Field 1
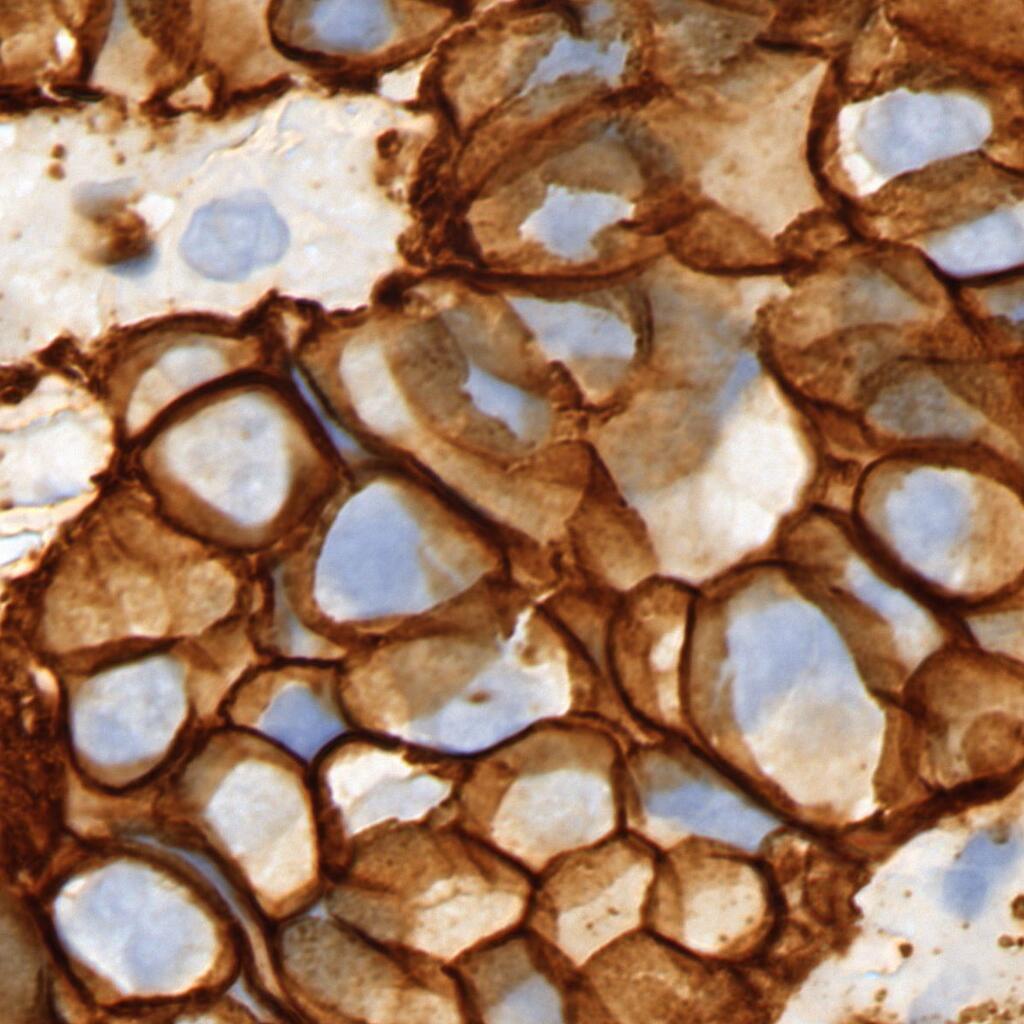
Immunostain for HER2 (ERBB2) on breast carcinoma, high-power view.
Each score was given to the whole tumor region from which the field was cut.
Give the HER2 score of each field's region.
Region's HER2 IHC score: 3+, positive. This score means intense, complete circumferential membrane staining in over 10% of tumor cells. One field does not decide a patient's score, which is read over all tumor cells in the specimen.
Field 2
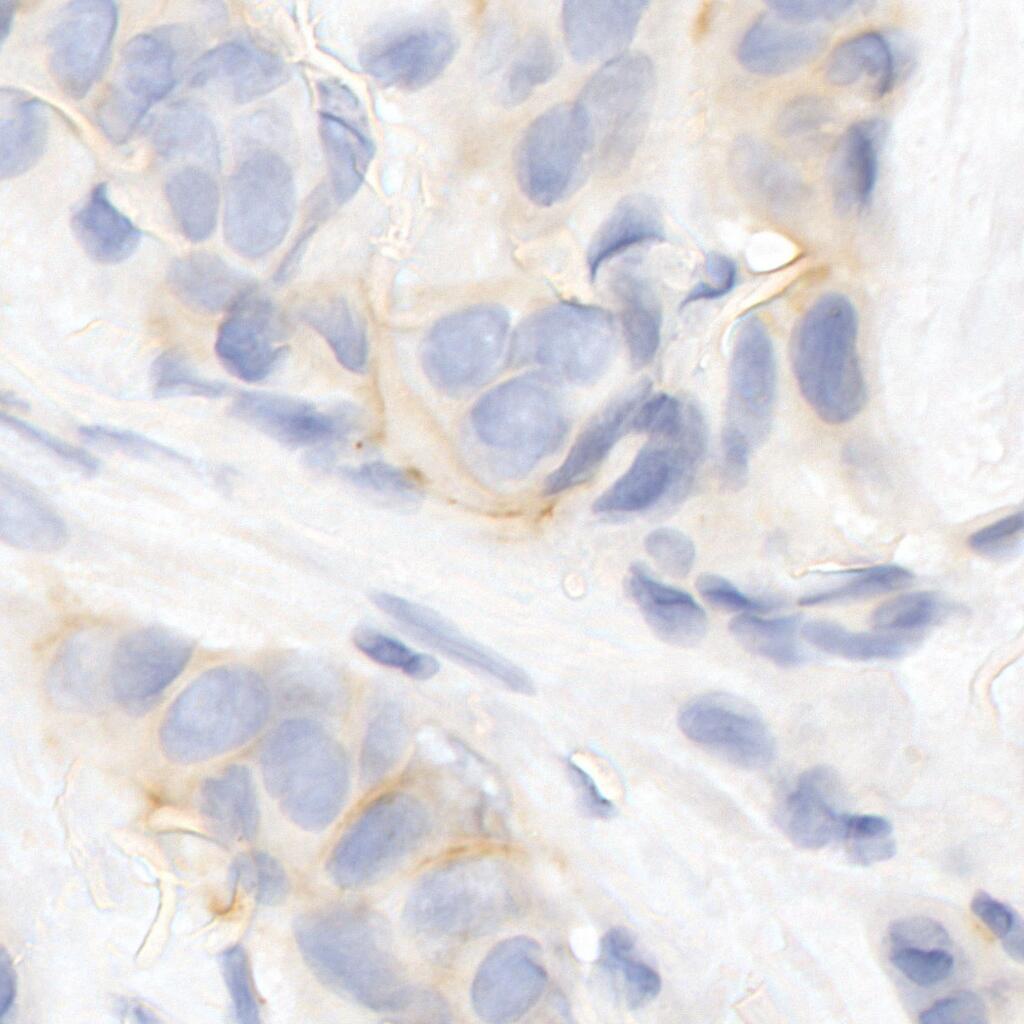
The region scores 1+, a score defined as faint or weak, incomplete membrane staining. The result is negative.